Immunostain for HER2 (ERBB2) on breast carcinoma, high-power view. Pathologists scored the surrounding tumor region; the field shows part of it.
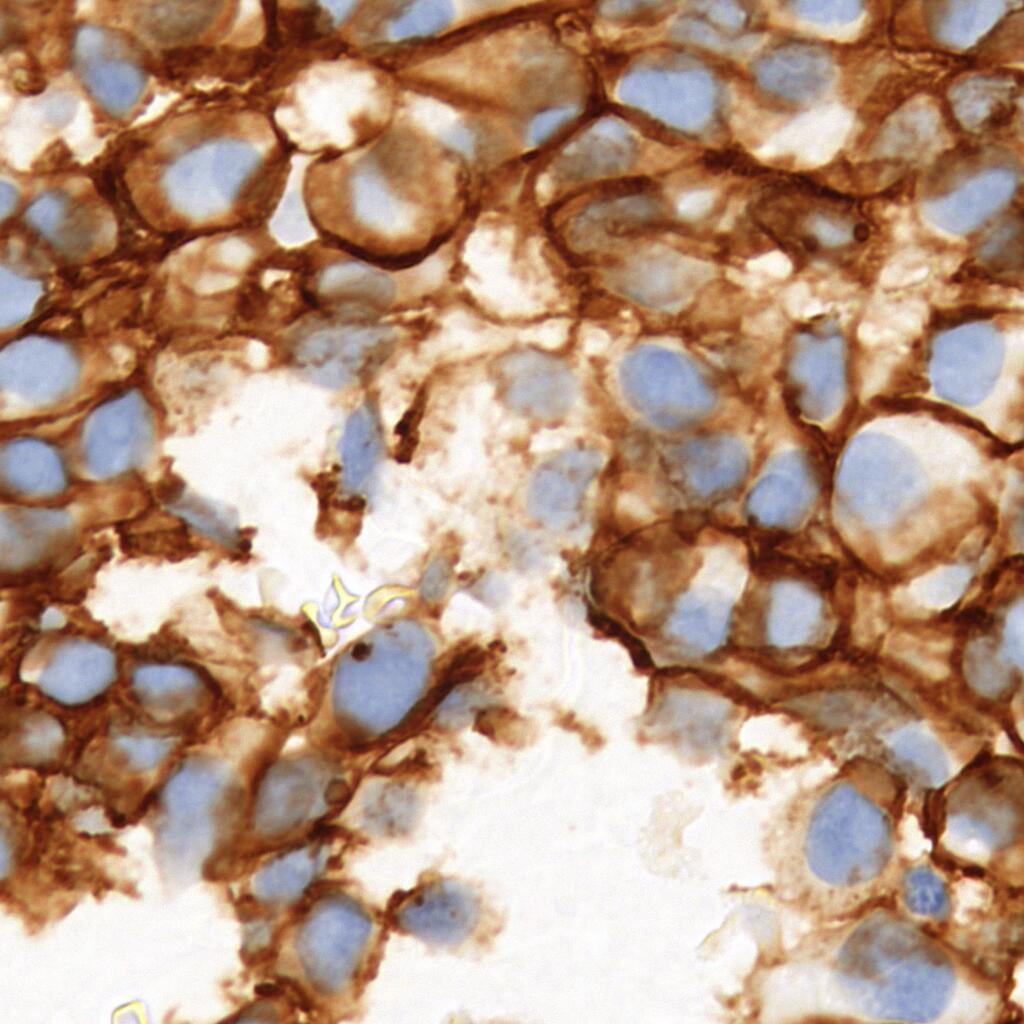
HER2 score of the region: 3+
Interpretation: positive